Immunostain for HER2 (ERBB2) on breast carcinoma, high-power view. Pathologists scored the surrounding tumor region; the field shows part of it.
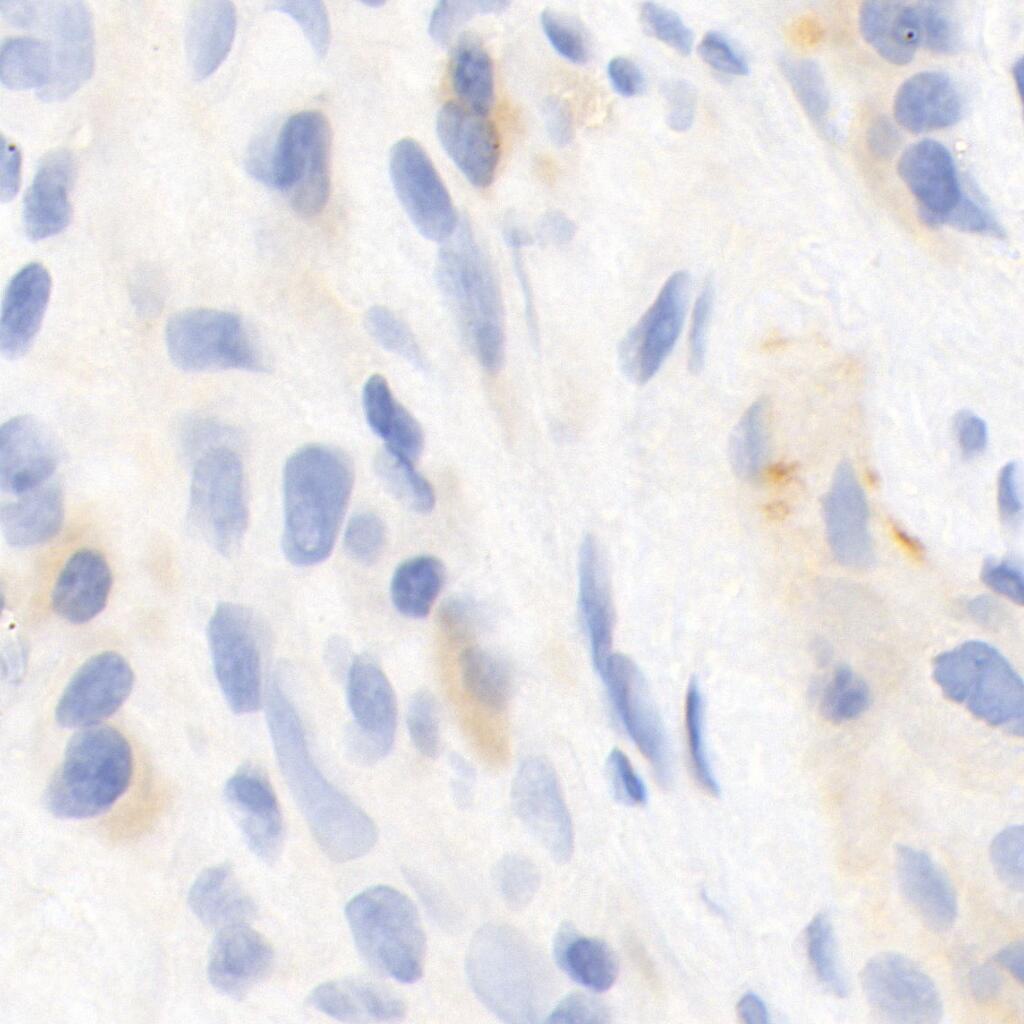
{"region_her2_score": "0", "interpretation": "negative"}